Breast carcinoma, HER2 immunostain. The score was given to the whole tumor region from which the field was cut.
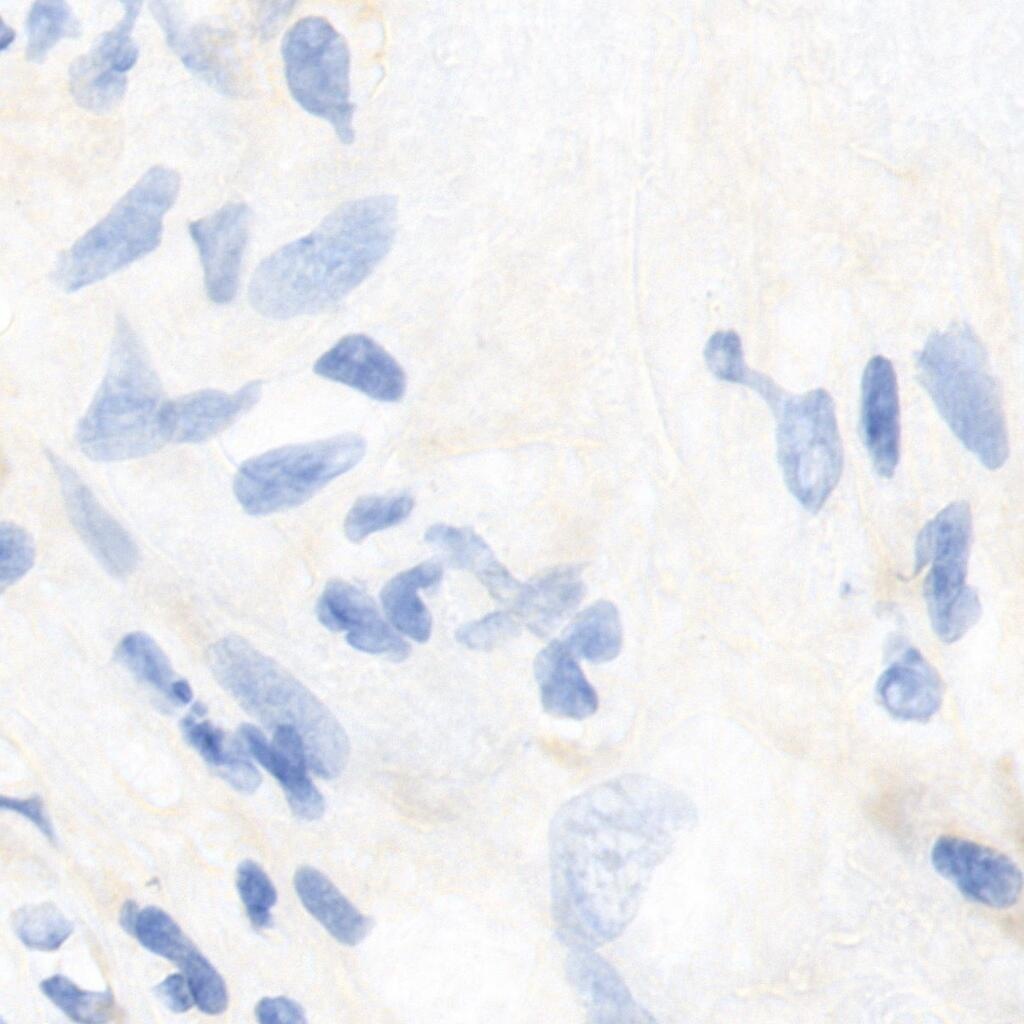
HER2 score of the region: 0
Interpretation: negative